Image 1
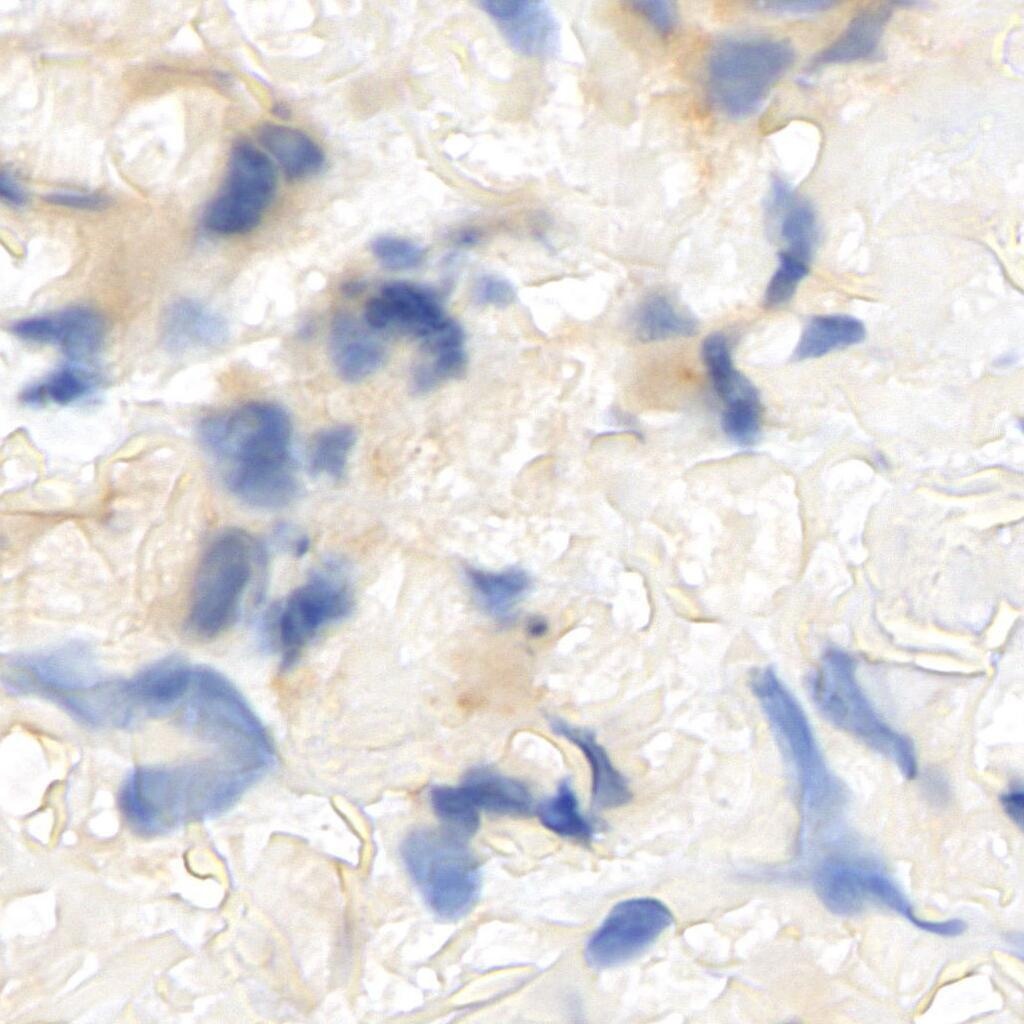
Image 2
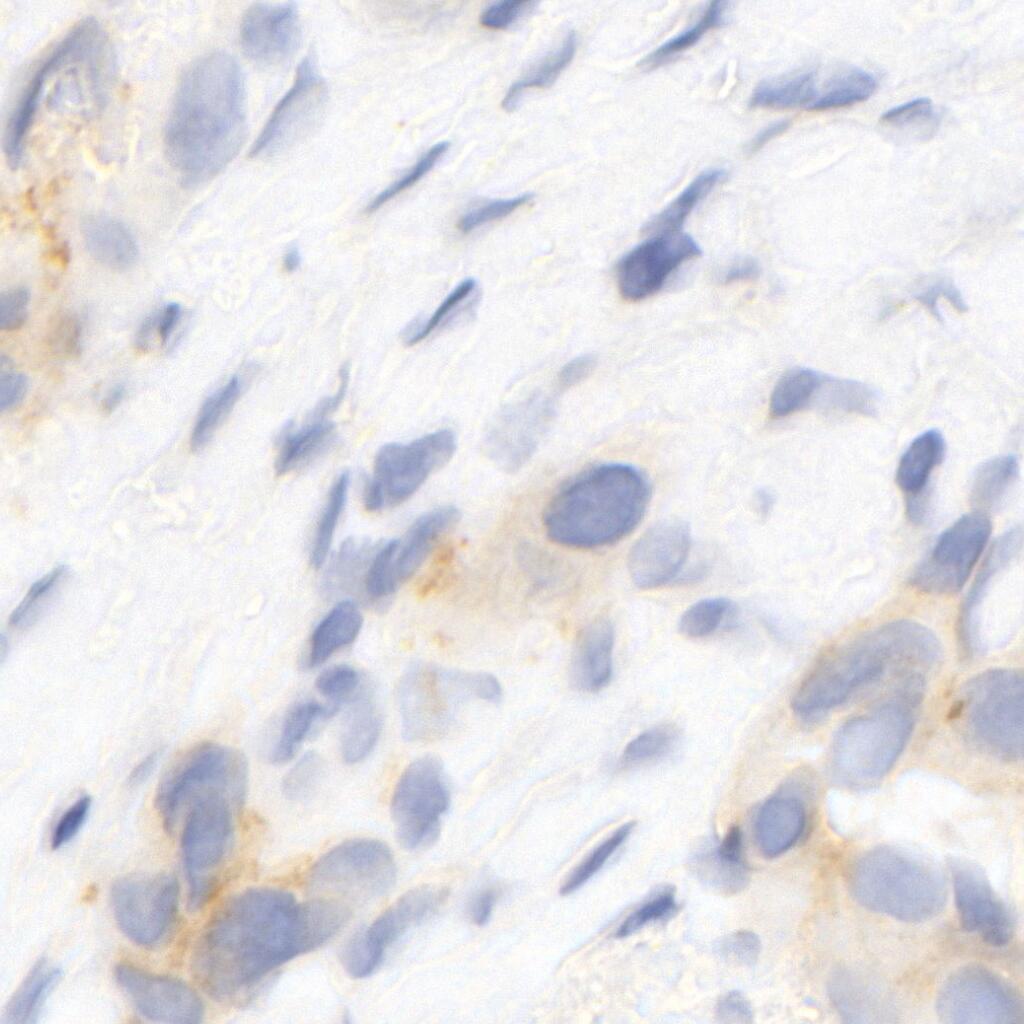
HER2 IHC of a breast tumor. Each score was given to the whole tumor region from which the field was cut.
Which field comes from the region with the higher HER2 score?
The region of Image 2 (1+) scores higher than the region of Image 1 (0).
Image 1: negative.
Image 2: negative.